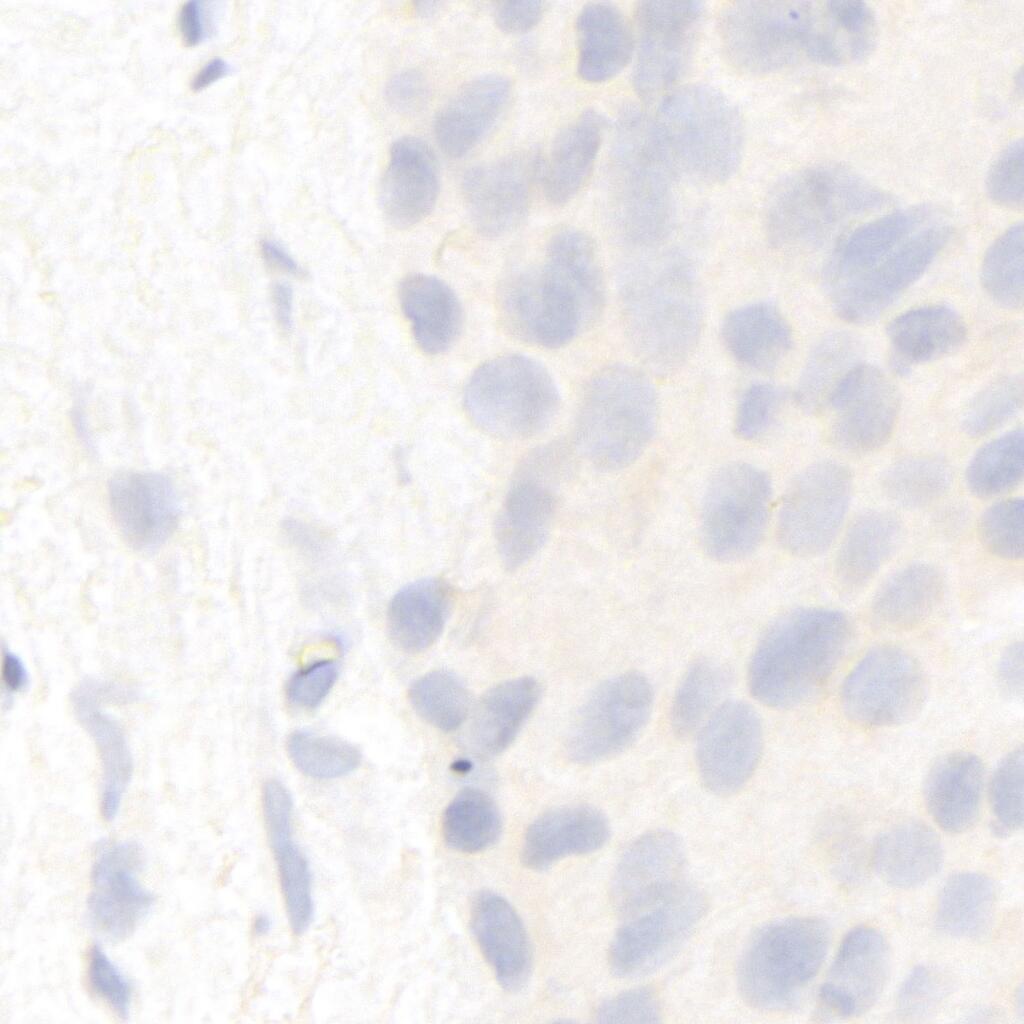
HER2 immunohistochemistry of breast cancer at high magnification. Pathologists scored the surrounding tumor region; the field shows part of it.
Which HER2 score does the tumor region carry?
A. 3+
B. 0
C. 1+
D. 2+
B. 0